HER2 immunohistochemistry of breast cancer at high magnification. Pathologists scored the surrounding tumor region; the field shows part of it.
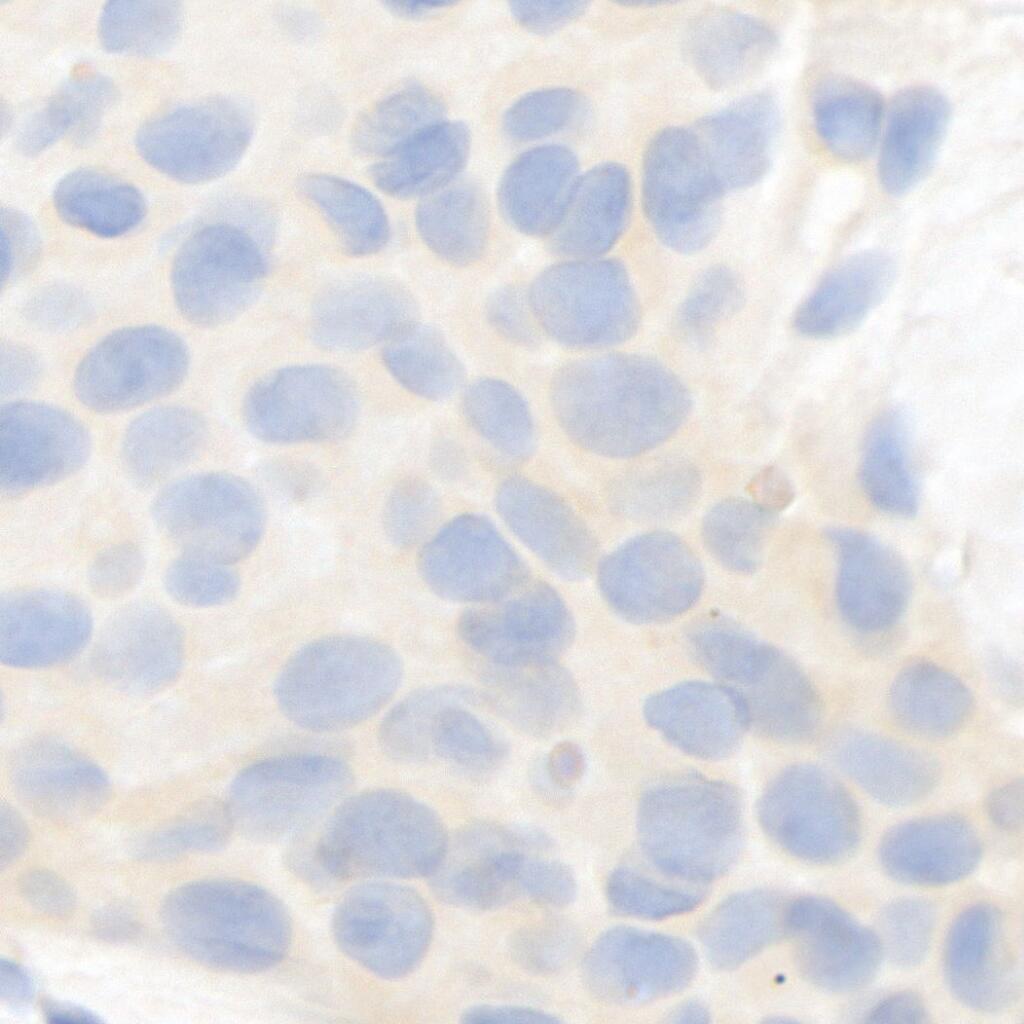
The region scores 0, which is negative. A patient's HER2 score is read over the whole tumor, not one field.